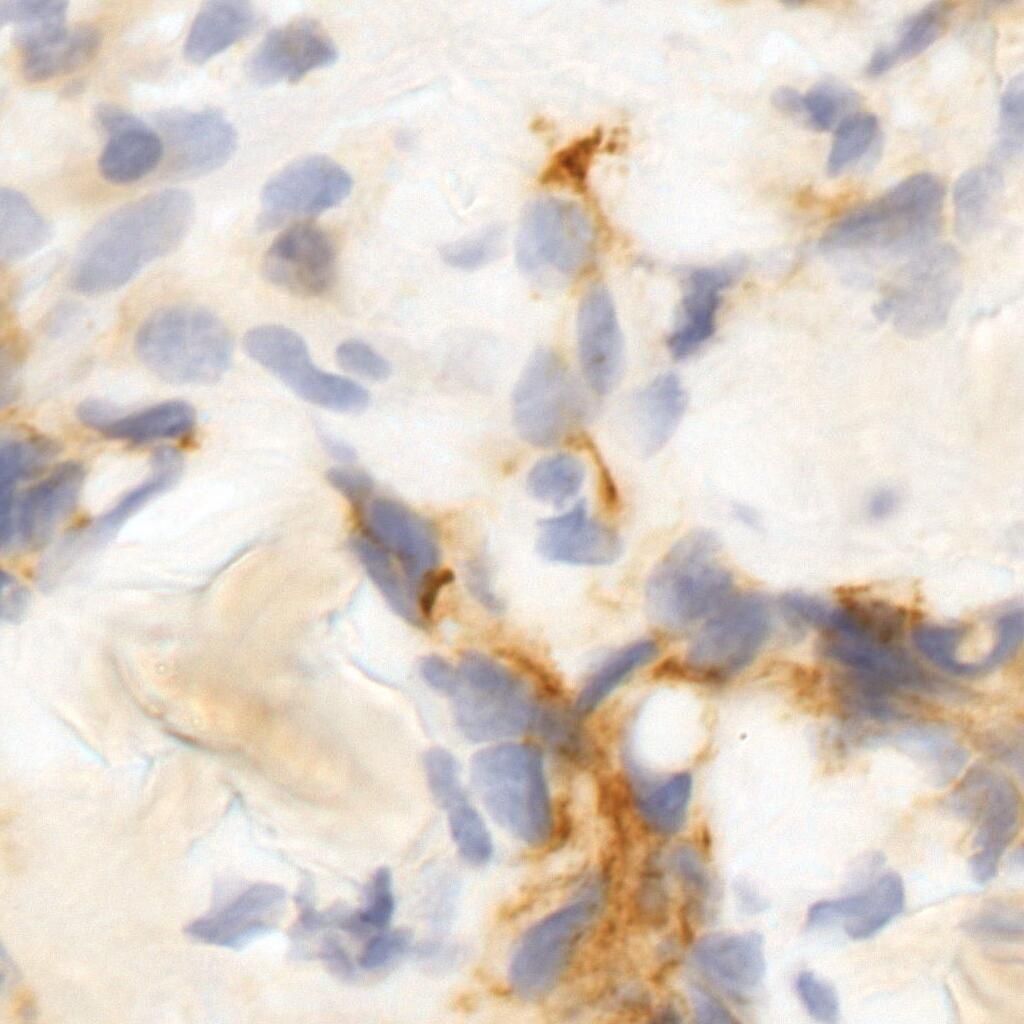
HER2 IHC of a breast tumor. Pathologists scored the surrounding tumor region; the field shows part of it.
The region is negative for HER2 by immunohistochemistry (score 1+). One field does not decide a patient's score, which is read over all tumor cells in the specimen.